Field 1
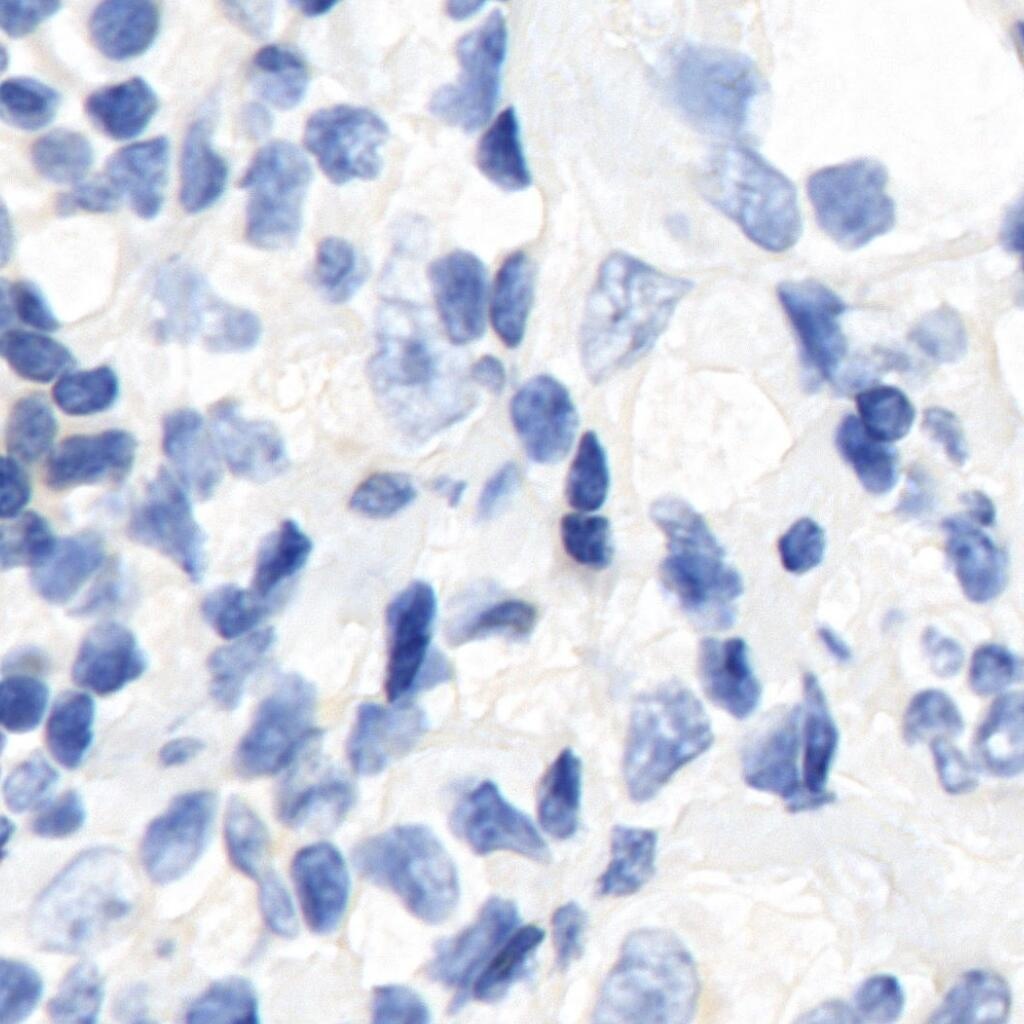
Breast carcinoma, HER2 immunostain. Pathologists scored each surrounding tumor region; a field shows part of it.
HER2 score of the region: 0 (negative).
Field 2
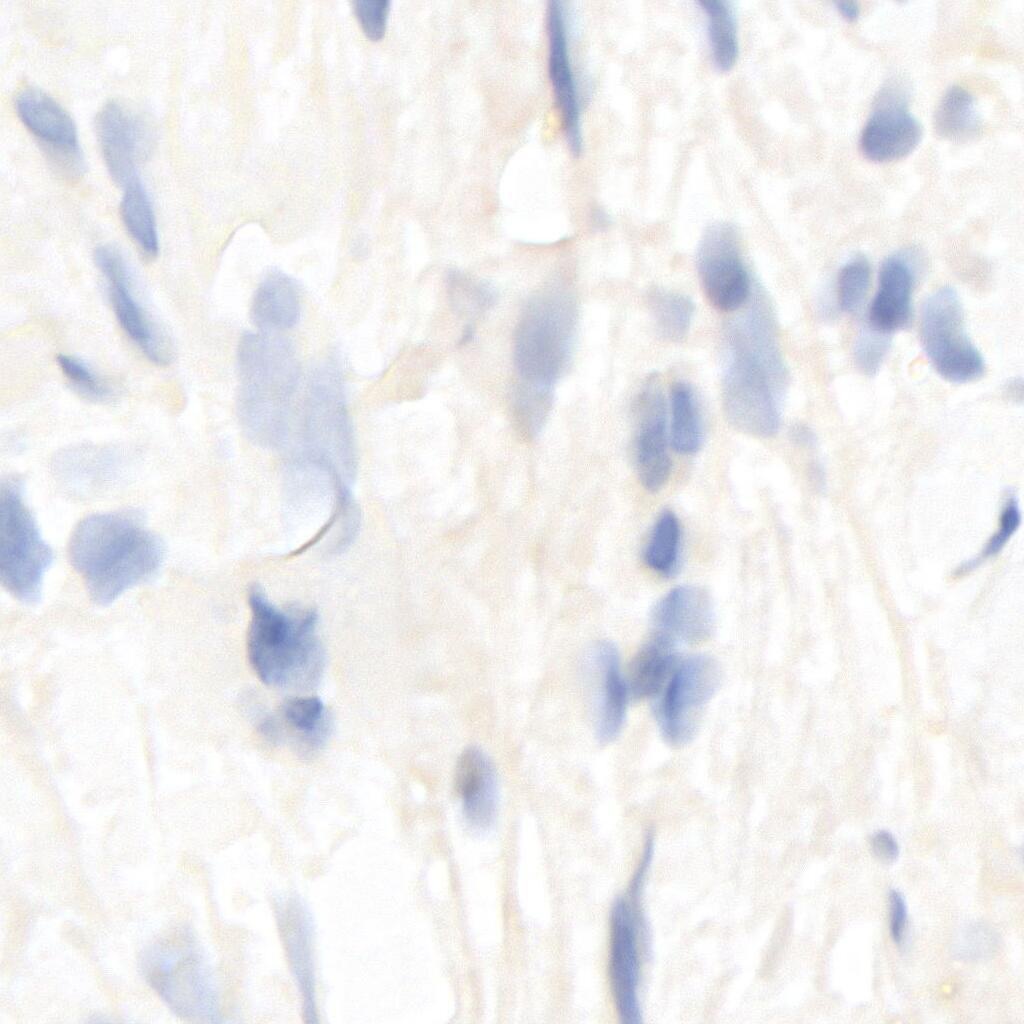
The region scores 0, which is negative.
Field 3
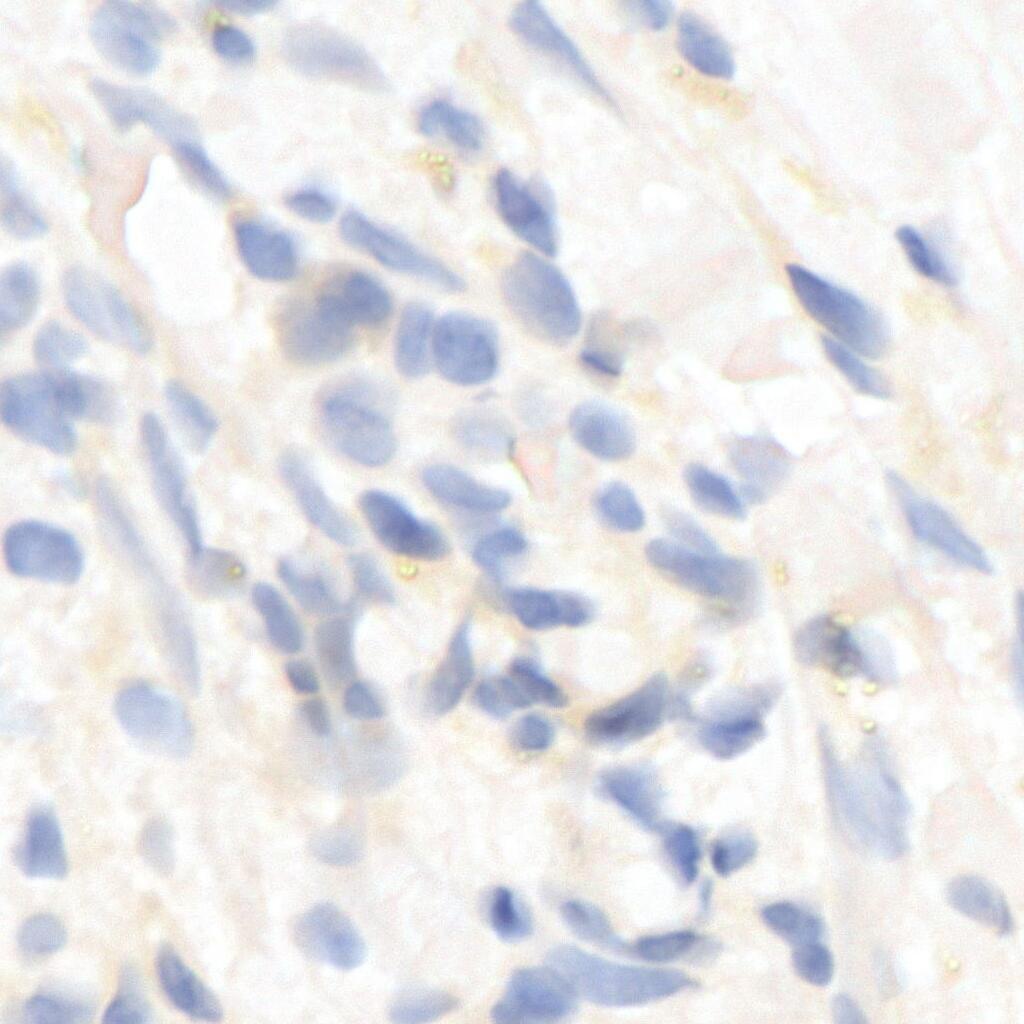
HER2 score of the region: 0 (negative).